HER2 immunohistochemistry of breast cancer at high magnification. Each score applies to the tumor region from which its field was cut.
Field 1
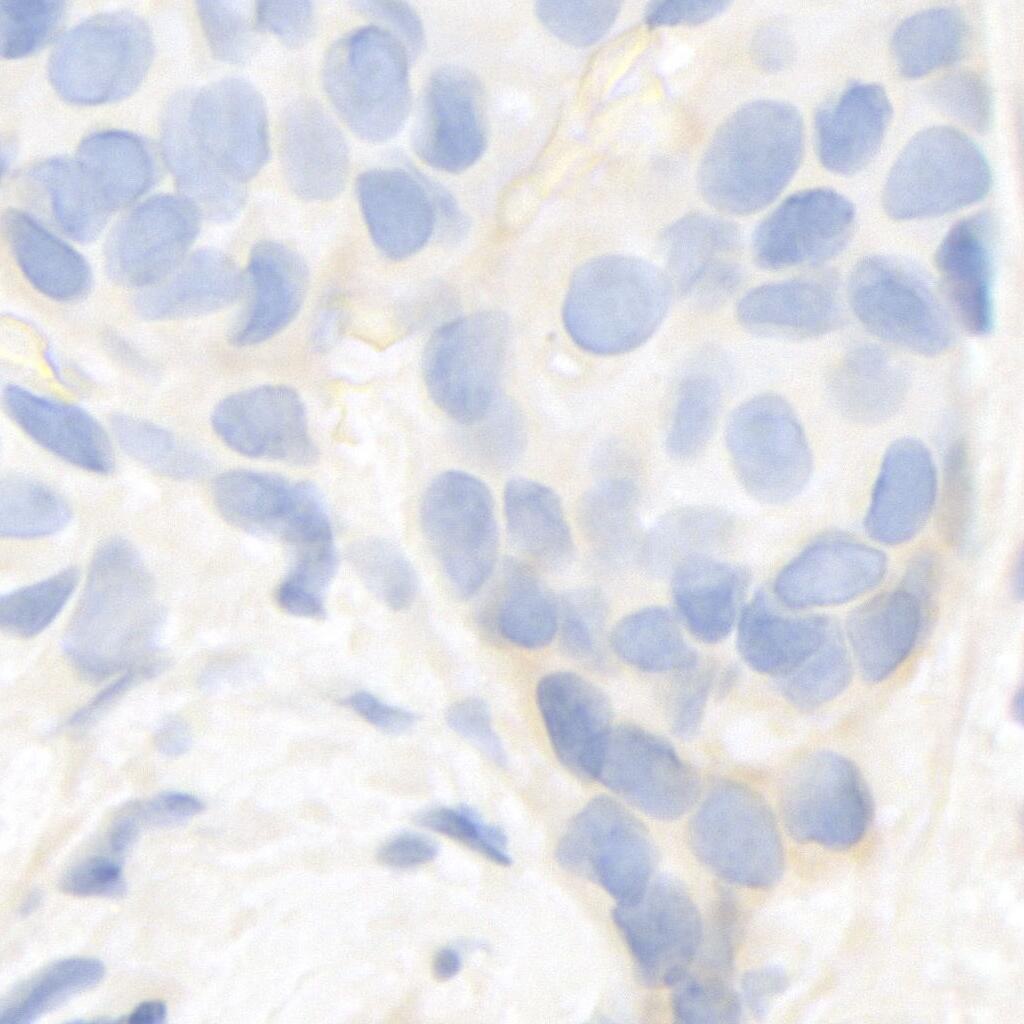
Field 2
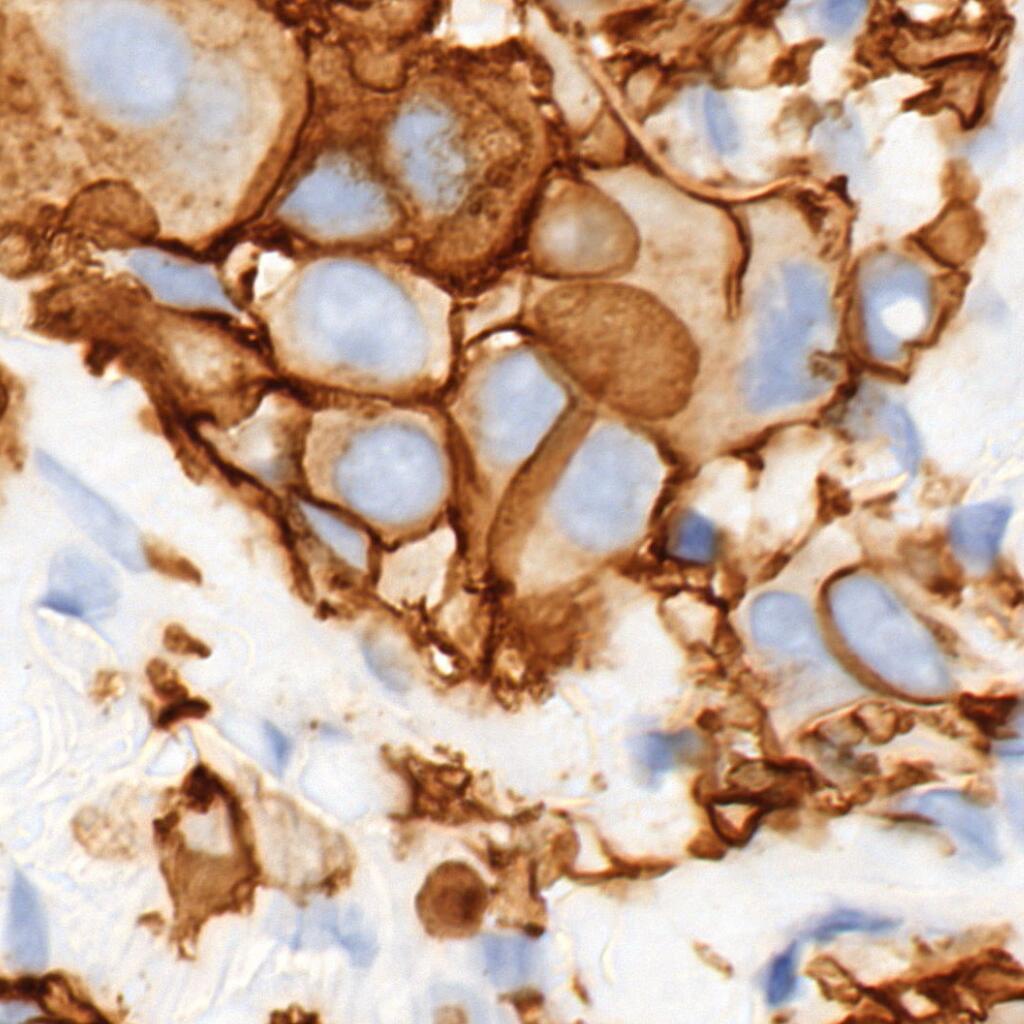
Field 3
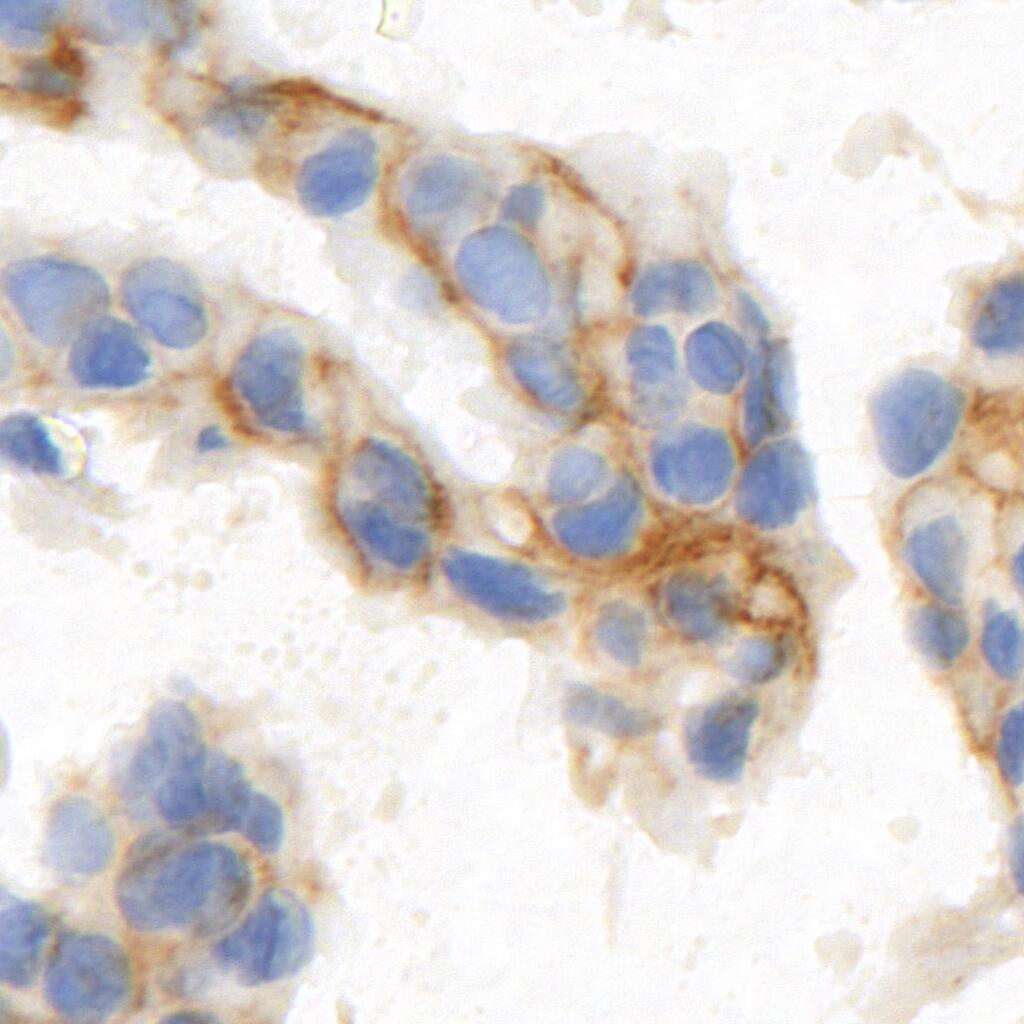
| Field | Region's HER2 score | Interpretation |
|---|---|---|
| 1 | 0 | negative |
| 2 | 3+ | positive |
| 3 | 1+ | negative |